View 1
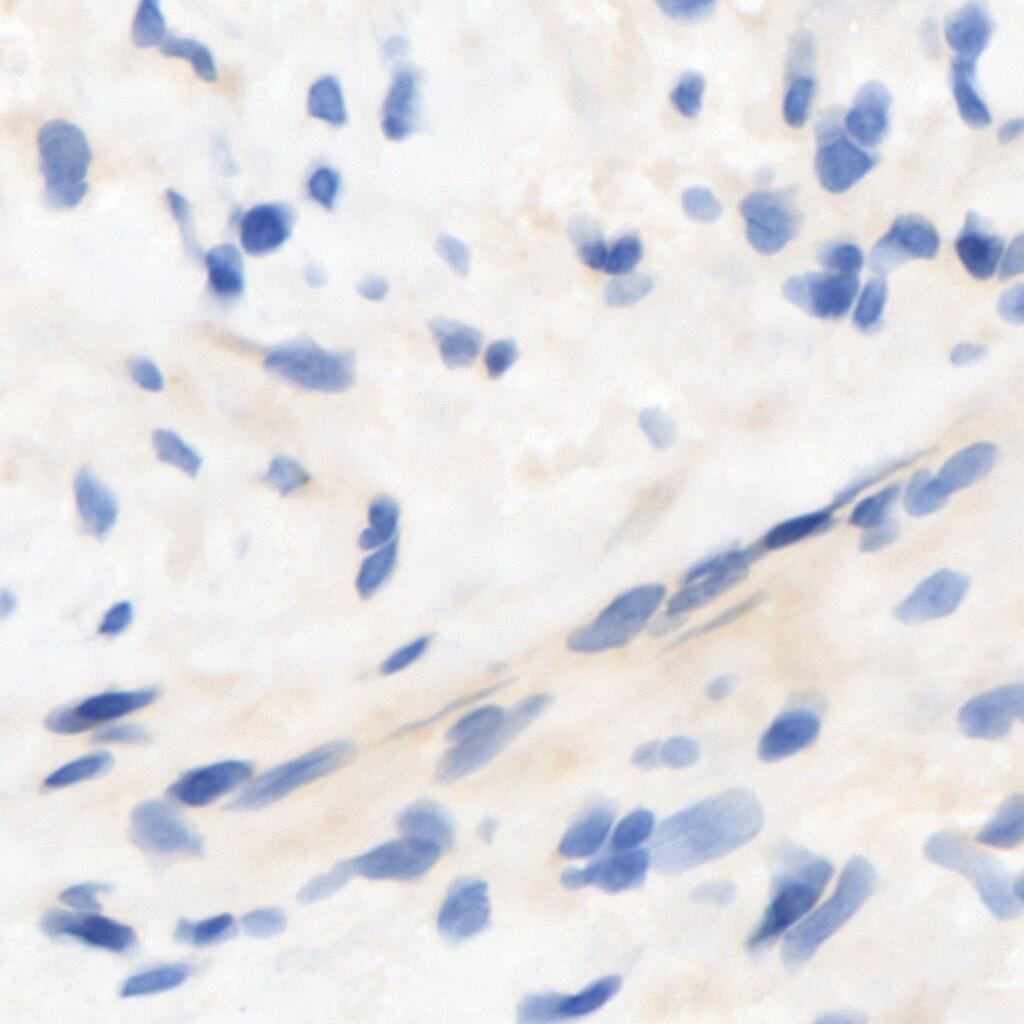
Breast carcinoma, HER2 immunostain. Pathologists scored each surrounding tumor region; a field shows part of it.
Region's HER2 IHC score: 0, negative.
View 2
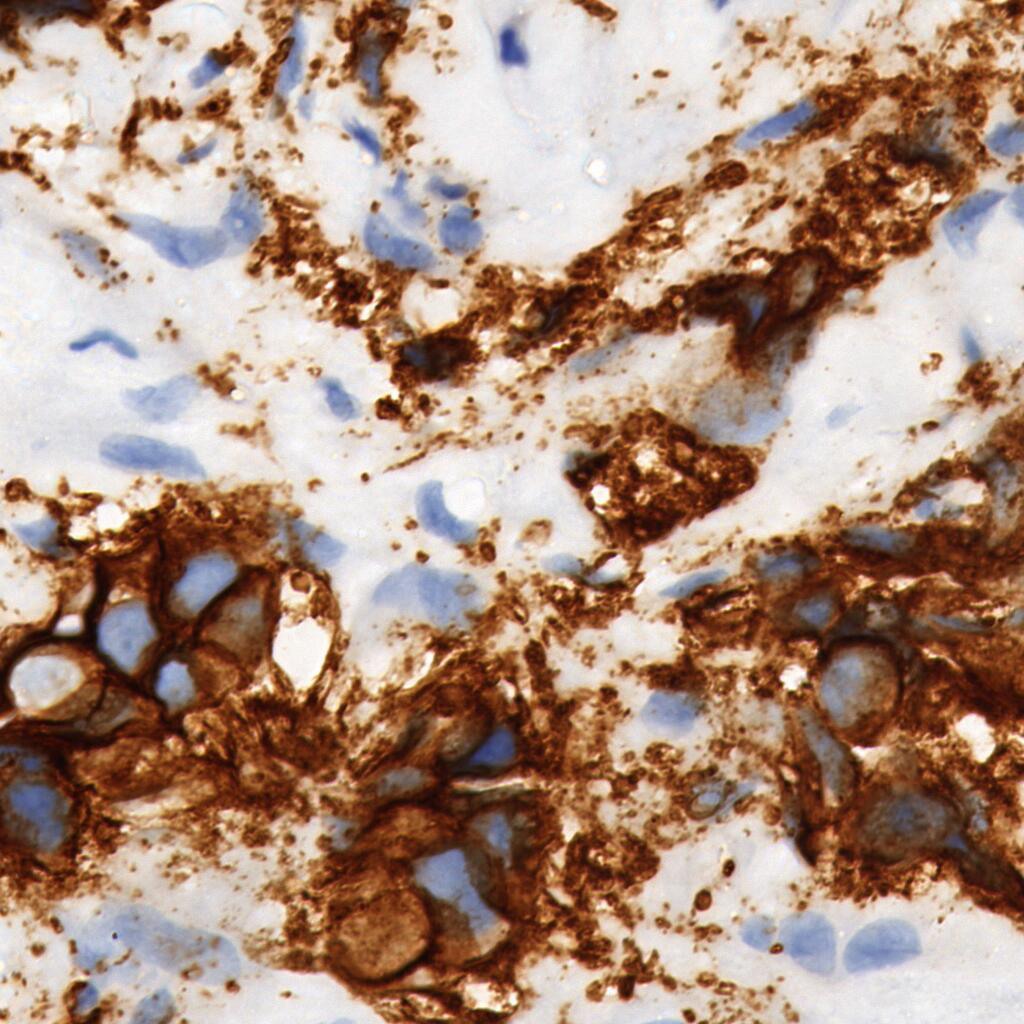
The region scores 3+, a score defined as intense, complete circumferential membrane staining in over 10% of tumor cells. The result is positive.
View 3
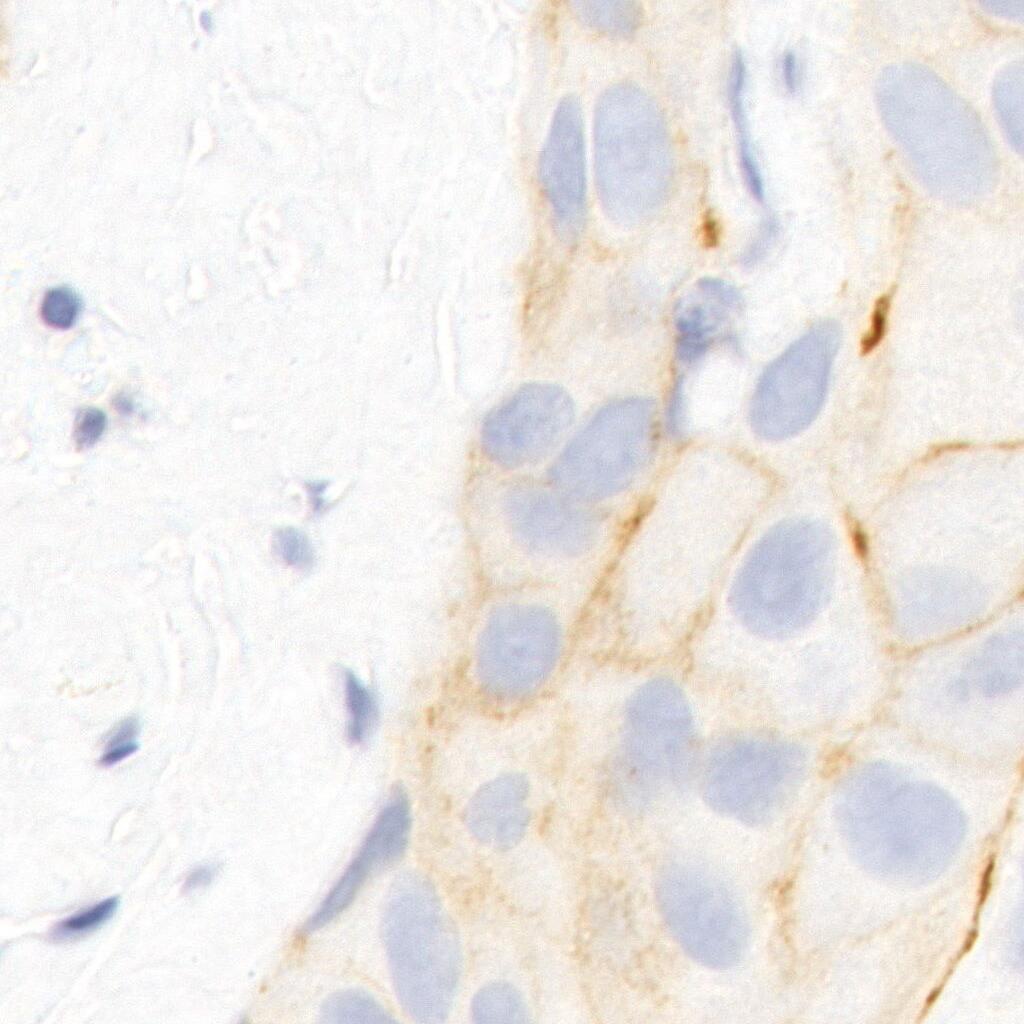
The region is negative for HER2 by immunohistochemistry (score 1+).